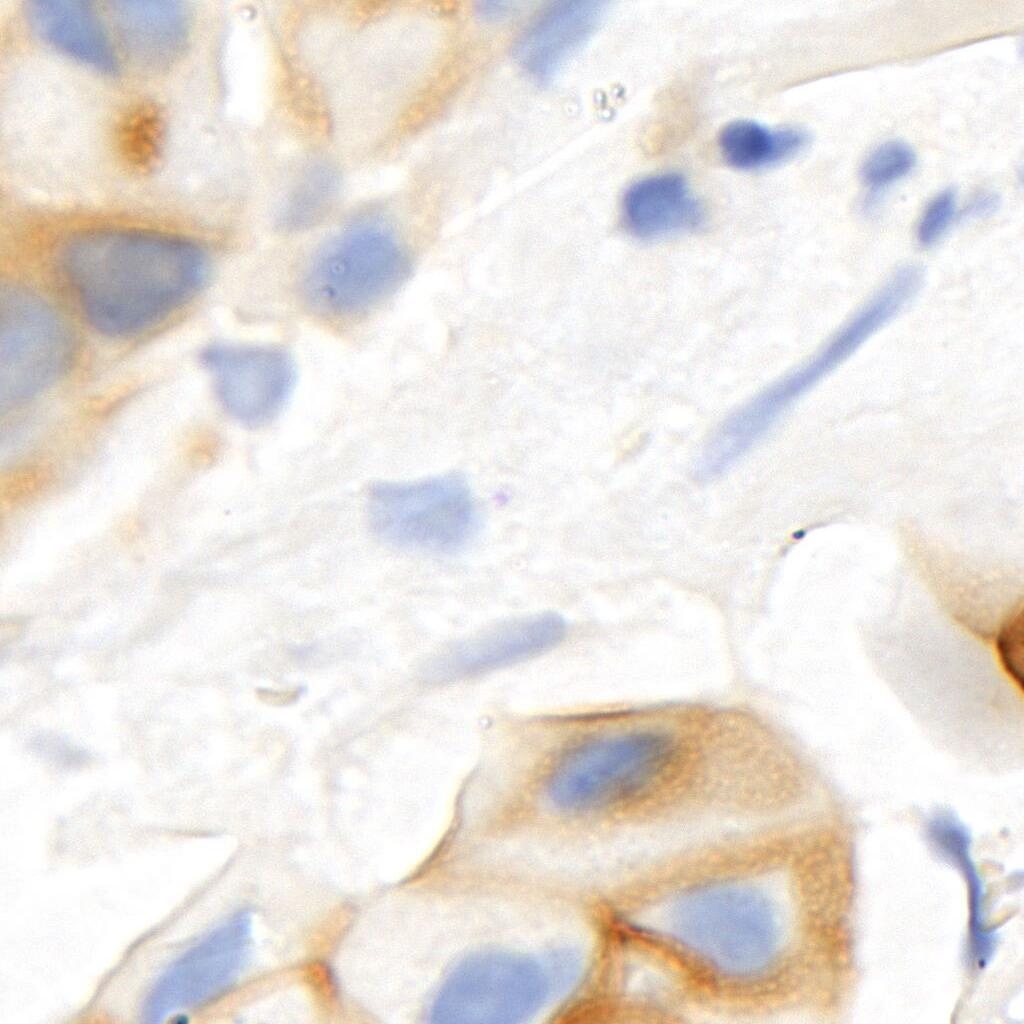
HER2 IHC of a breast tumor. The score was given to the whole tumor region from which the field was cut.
IHC score of the tumor region: 2+
Interpretation: equivocal. In situ hybridization is needed.